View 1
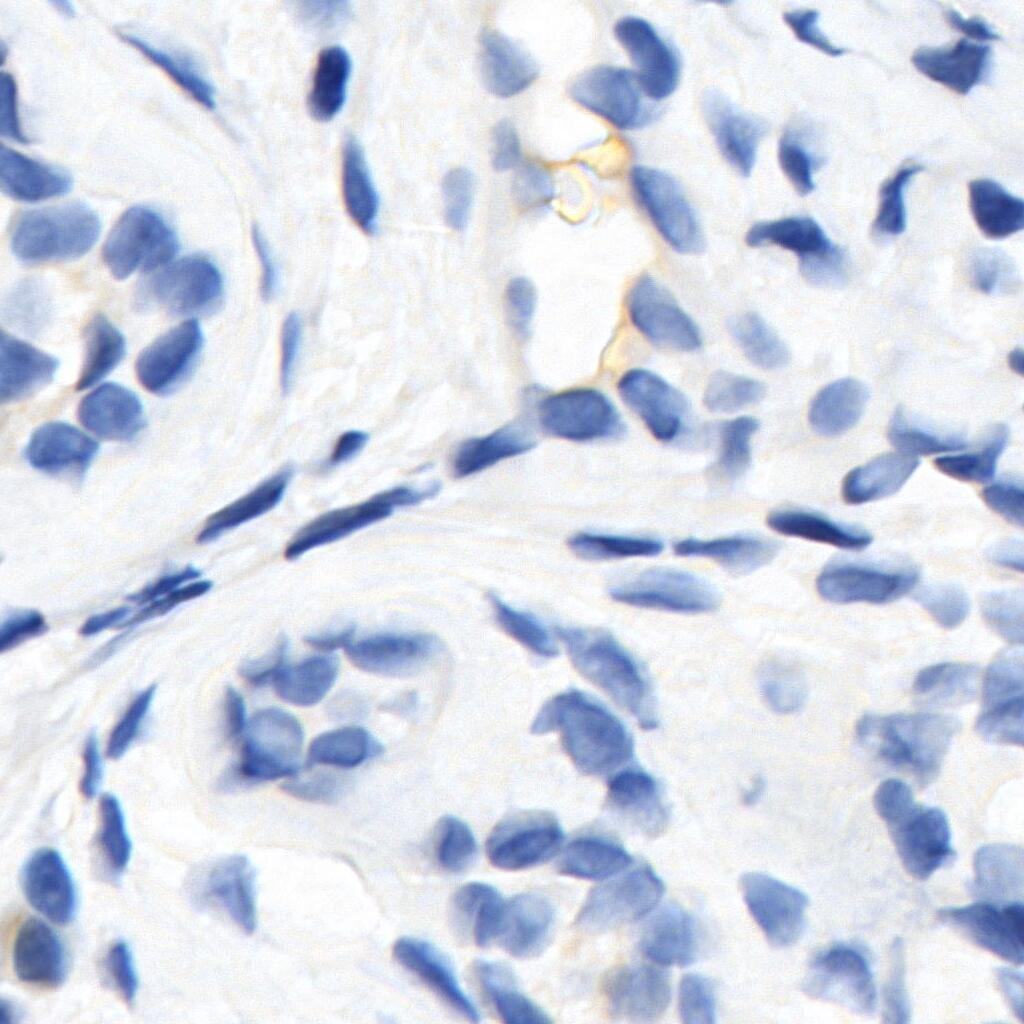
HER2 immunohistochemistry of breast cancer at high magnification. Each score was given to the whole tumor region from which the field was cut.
HER2 score of the region: 0, negative. One field does not decide a patient's score, which is read over all tumor cells in the specimen.
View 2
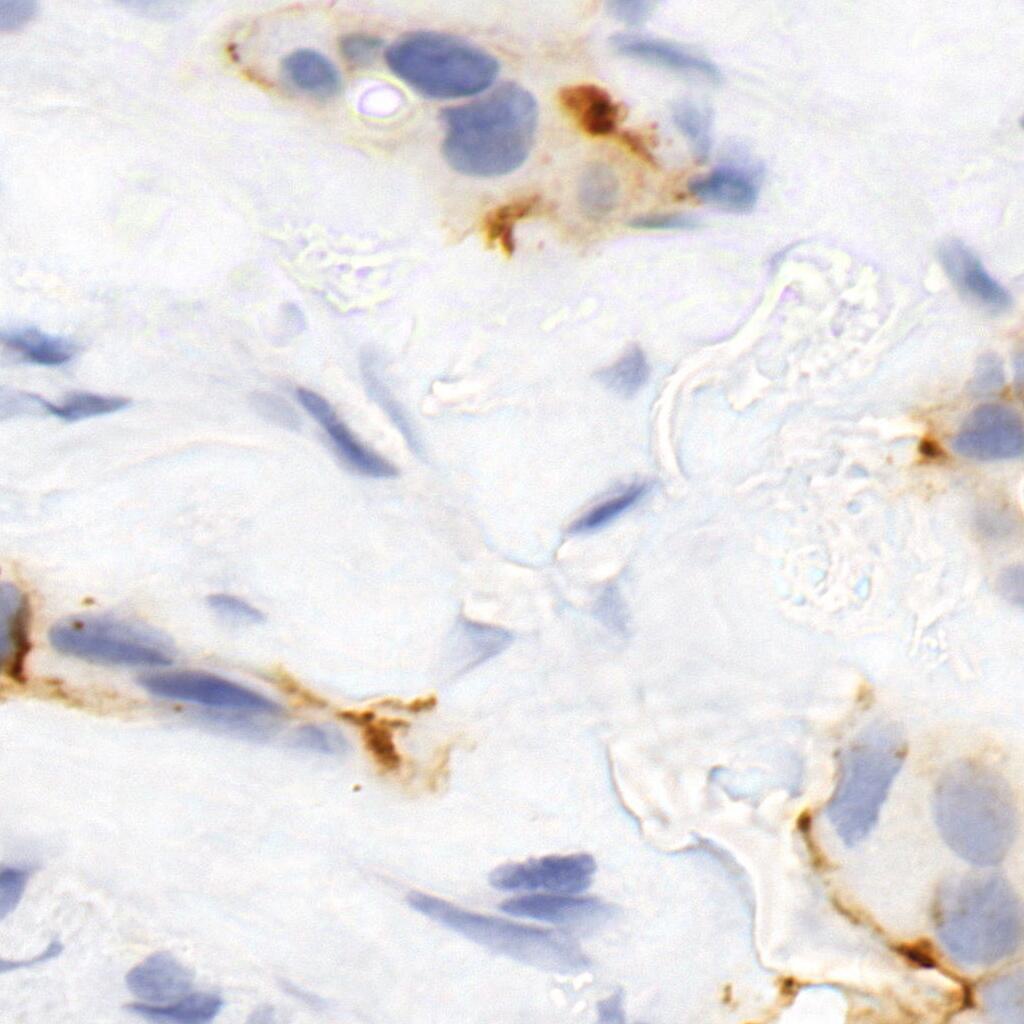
HER2 score of the region: 1+ (negative).
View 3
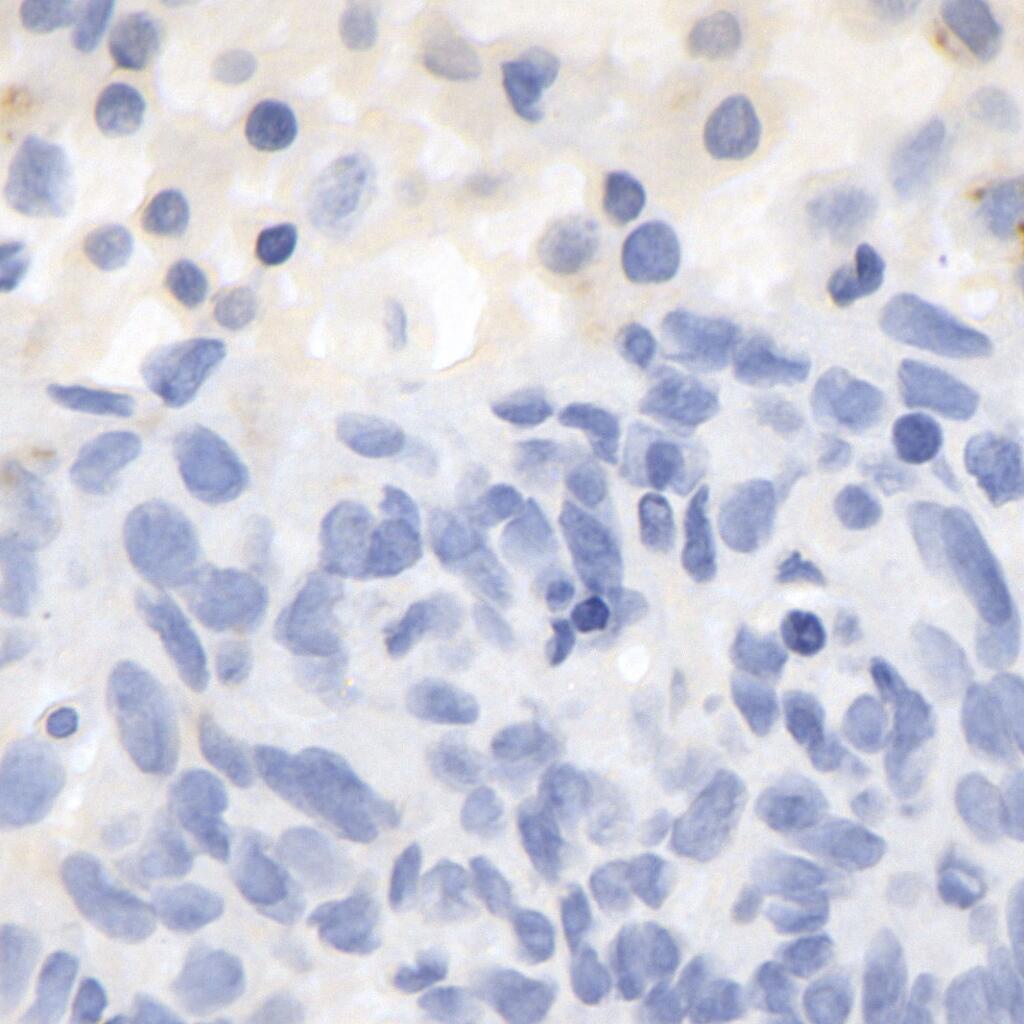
The region scores 0, which is negative.
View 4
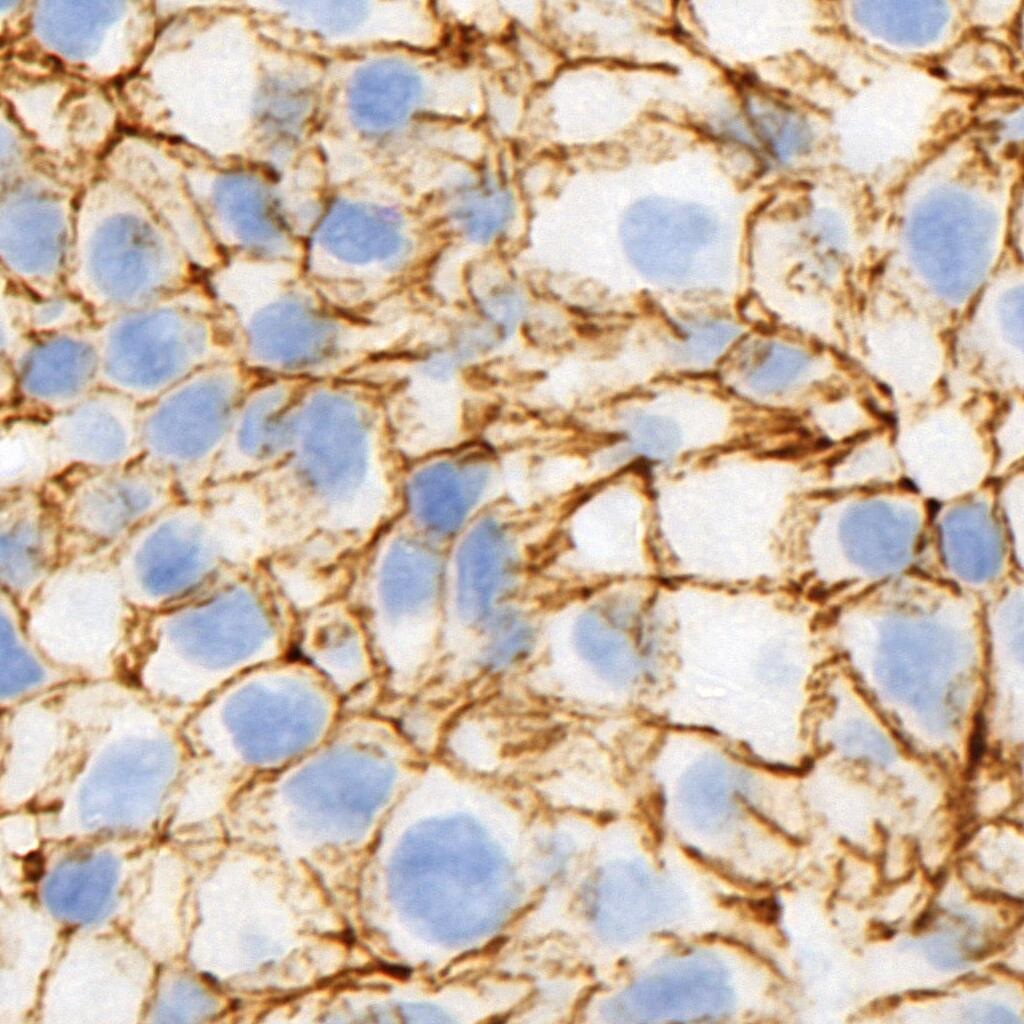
IHC score of the tumor region: 2+ (equivocal).